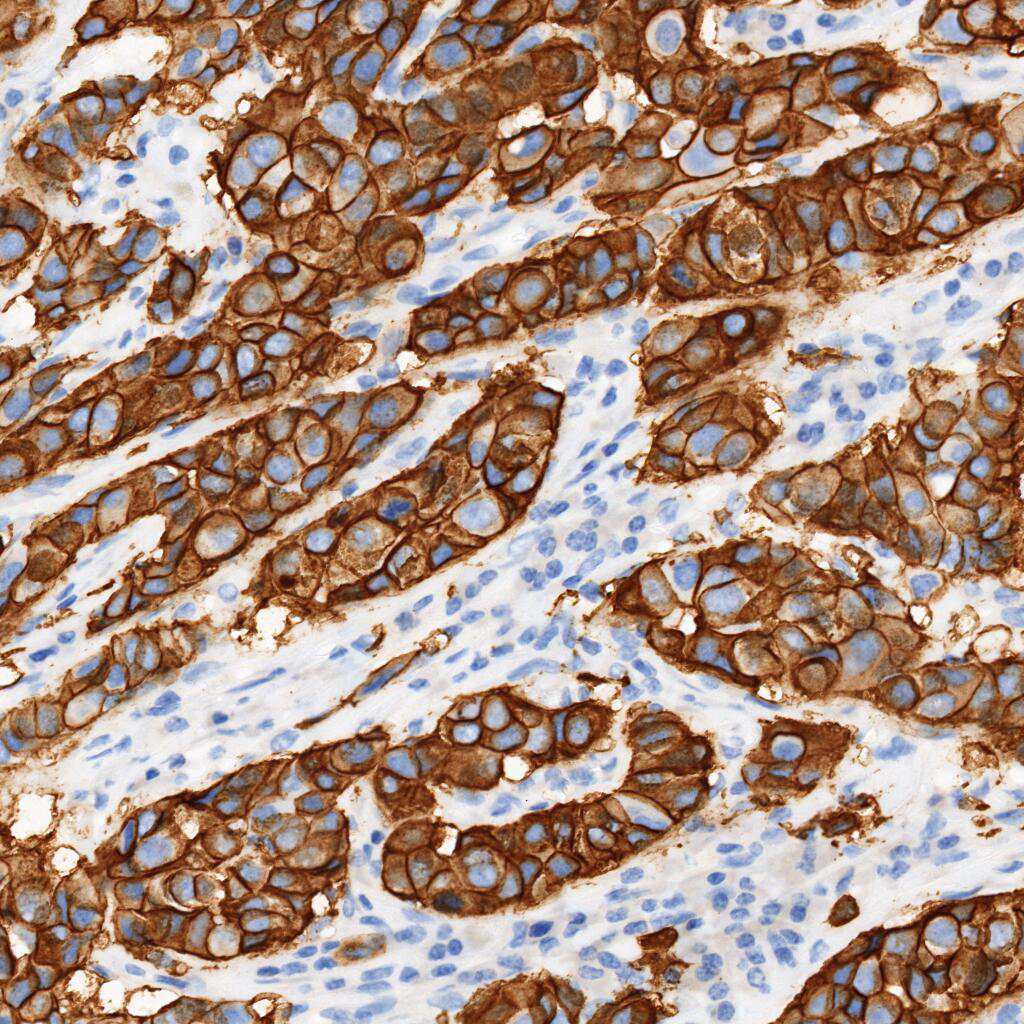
HER2 IHC of a breast tumor.
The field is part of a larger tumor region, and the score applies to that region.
IHC score of the tumor region: 3+
Interpretation: positive